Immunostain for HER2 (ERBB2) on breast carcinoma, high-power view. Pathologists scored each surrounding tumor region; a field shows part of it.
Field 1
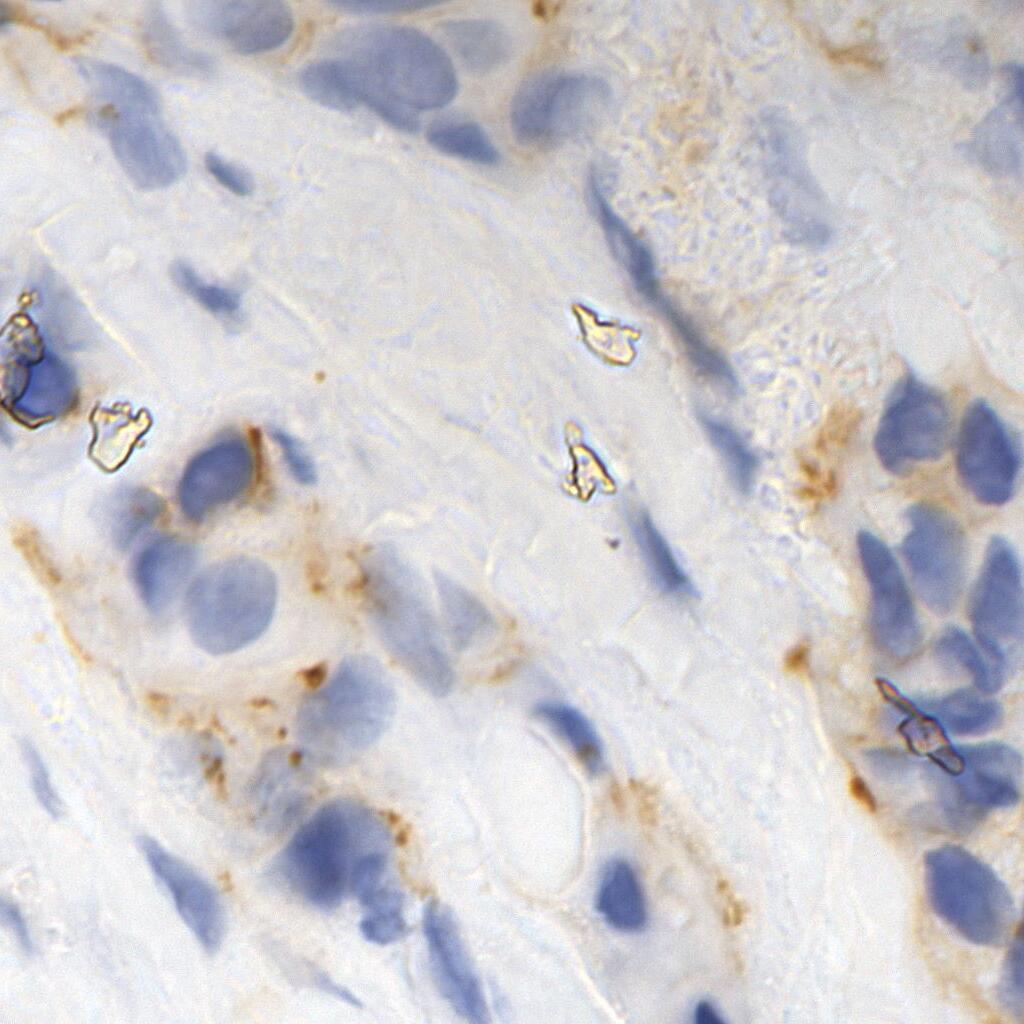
{"region_her2_score": "1+", "interpretation": "negative"}
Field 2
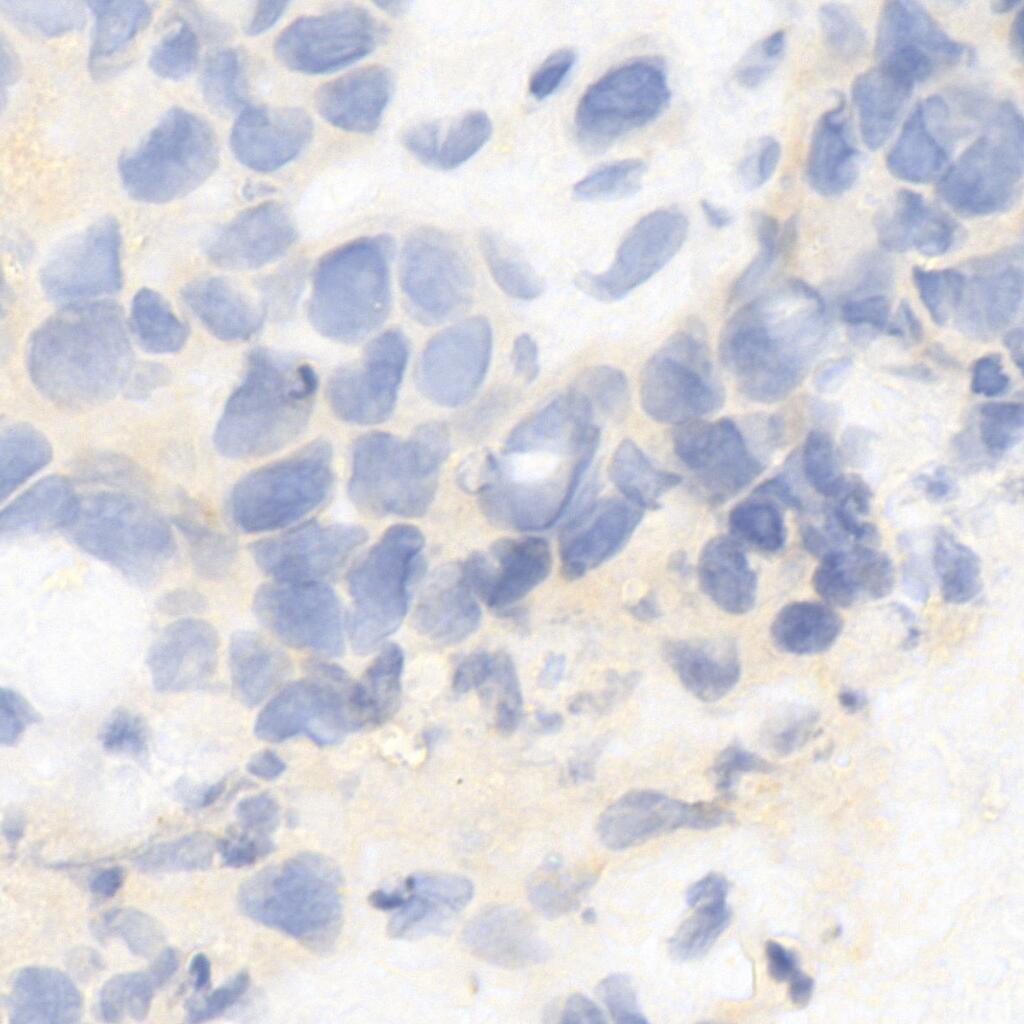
{"region_her2_ihc_score": "0", "interpretation": "negative"}
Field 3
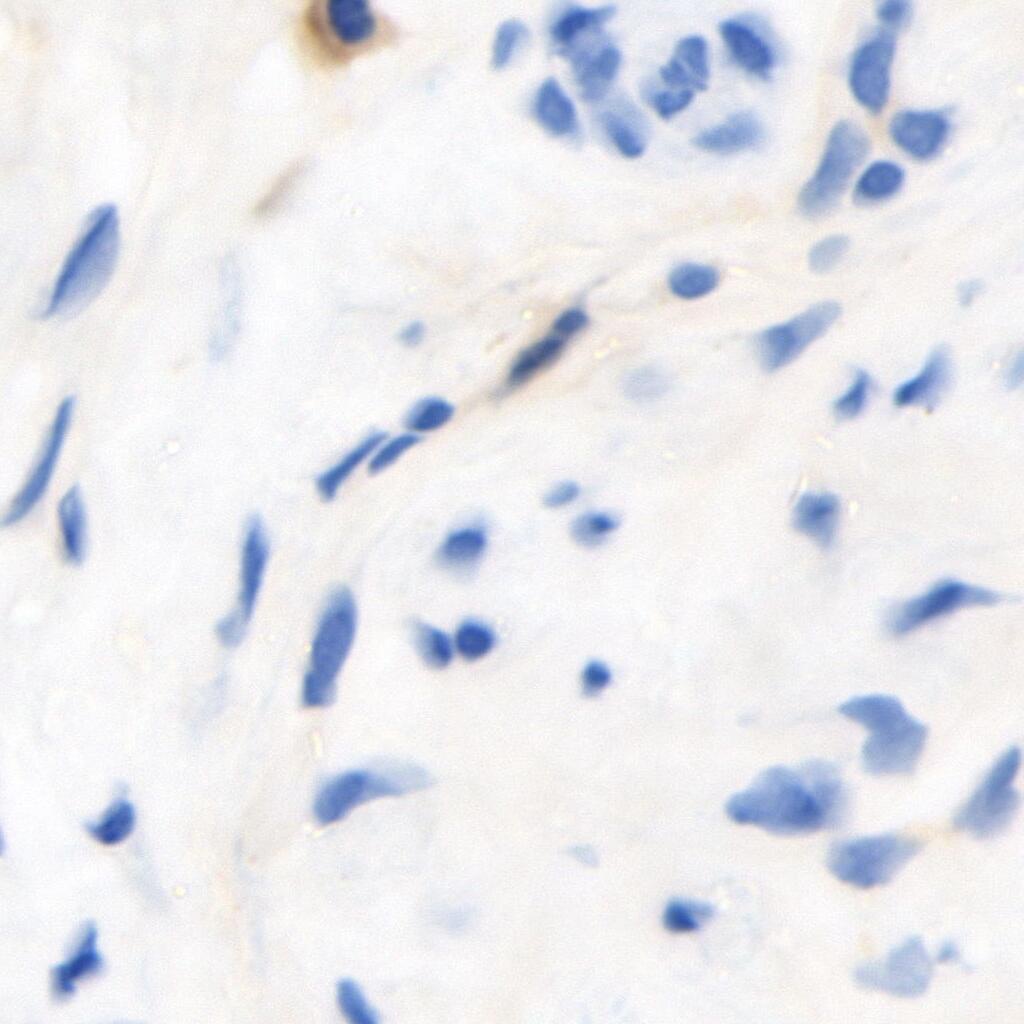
{"region_her2_score": "0", "interpretation": "negative"}